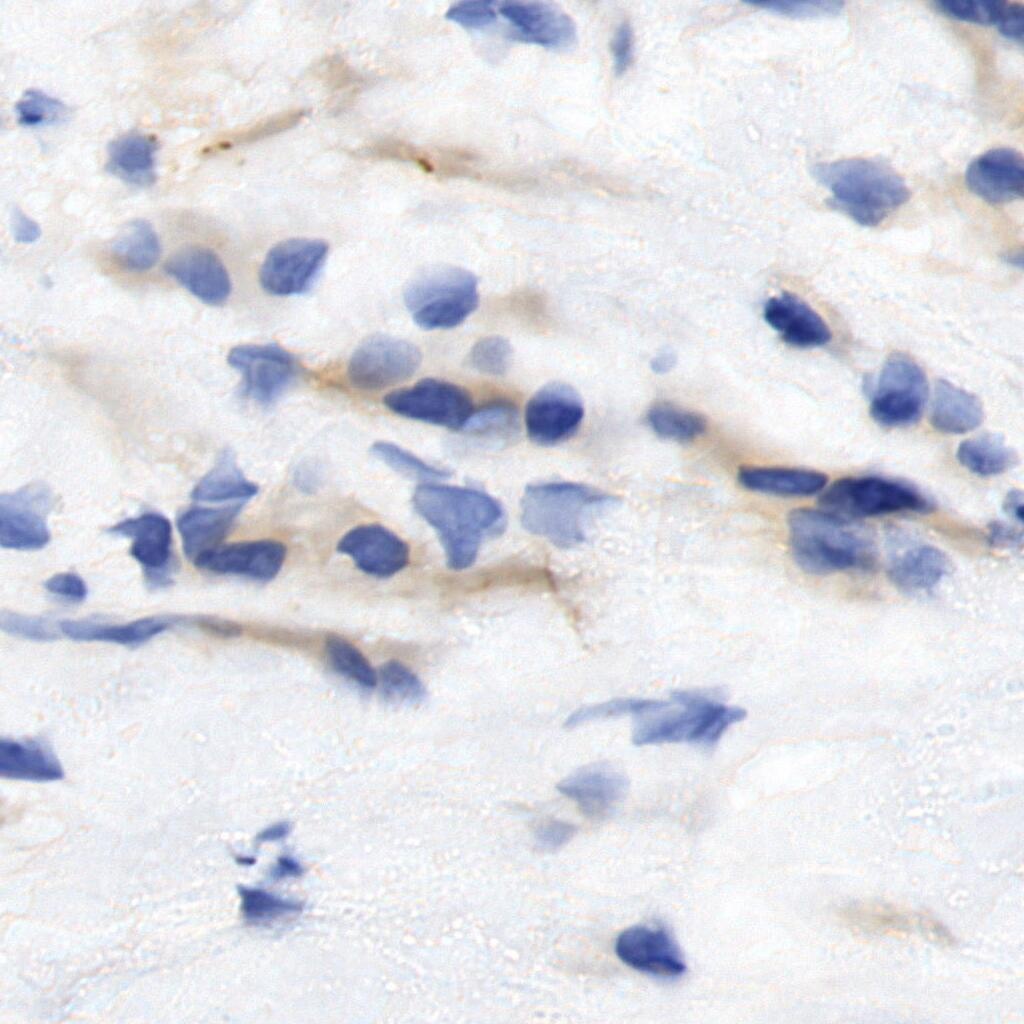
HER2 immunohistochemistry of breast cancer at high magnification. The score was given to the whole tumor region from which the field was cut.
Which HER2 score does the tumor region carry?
The region scores 0, which is negative.